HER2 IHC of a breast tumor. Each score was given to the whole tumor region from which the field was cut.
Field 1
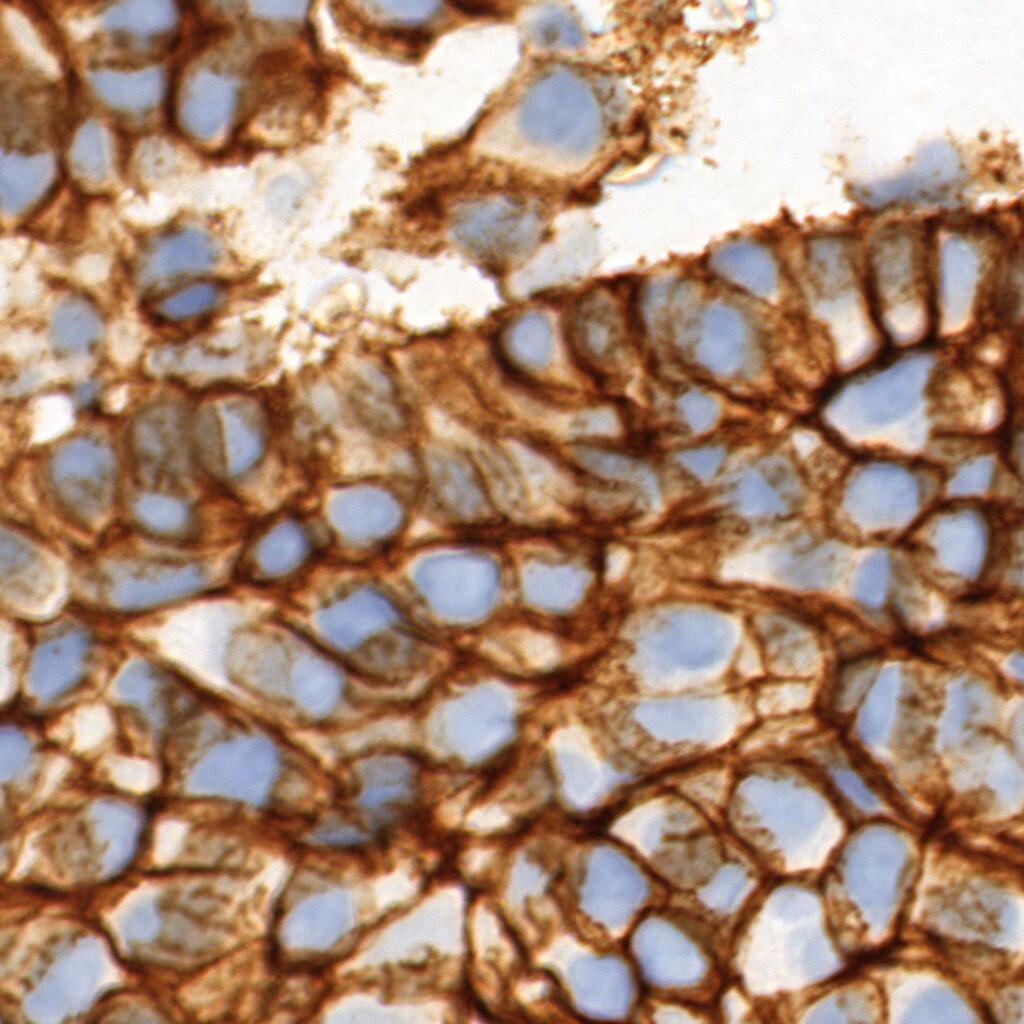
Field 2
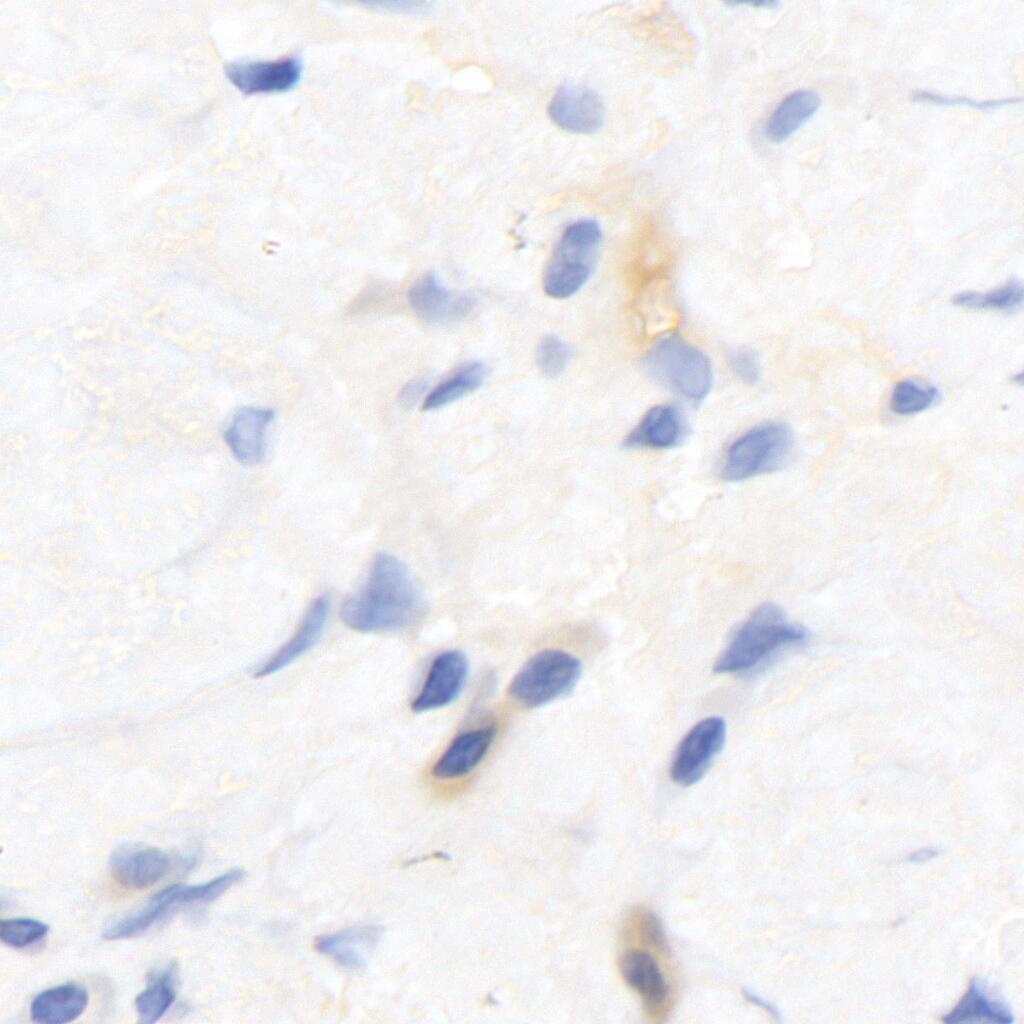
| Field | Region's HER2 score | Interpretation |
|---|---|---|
| 1 | 3+ | positive |
| 2 | 0 | negative |